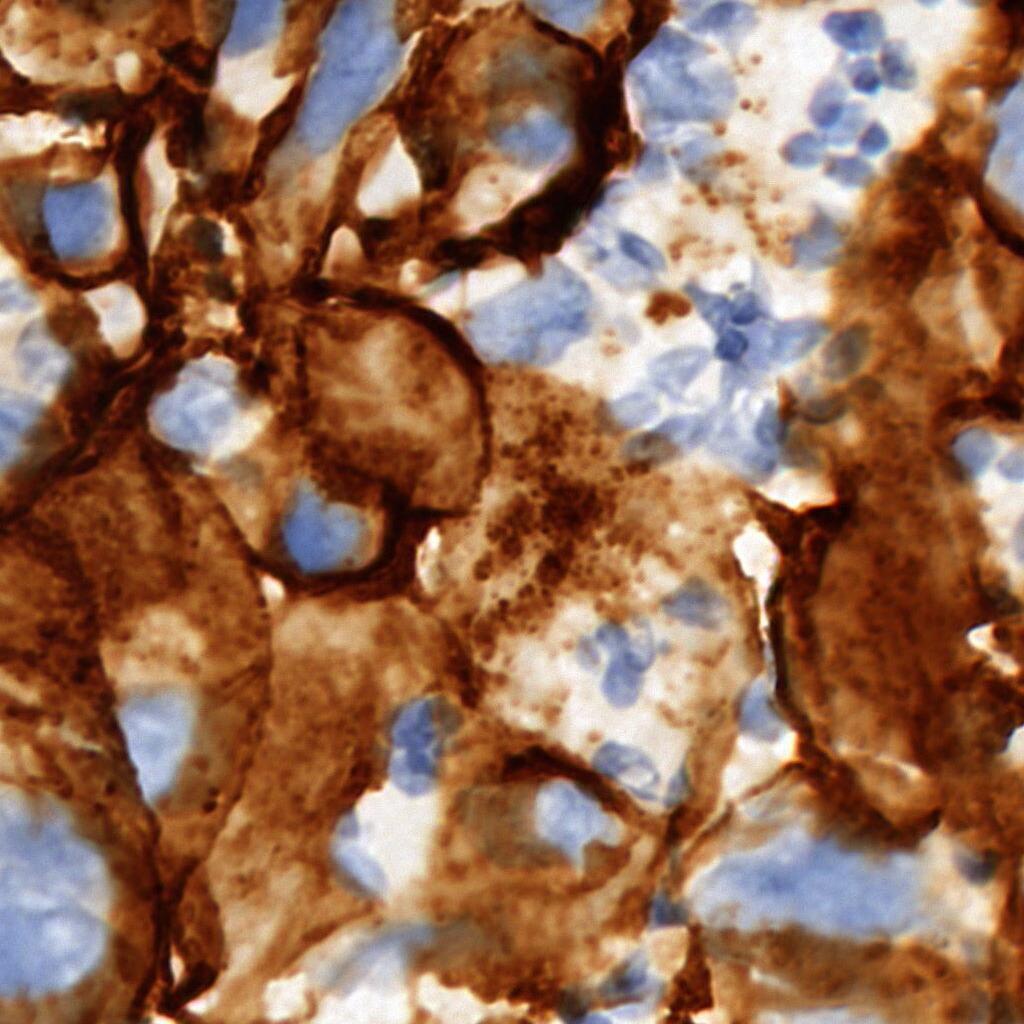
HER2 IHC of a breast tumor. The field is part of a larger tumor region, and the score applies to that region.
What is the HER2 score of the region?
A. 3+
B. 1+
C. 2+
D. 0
A. 3+